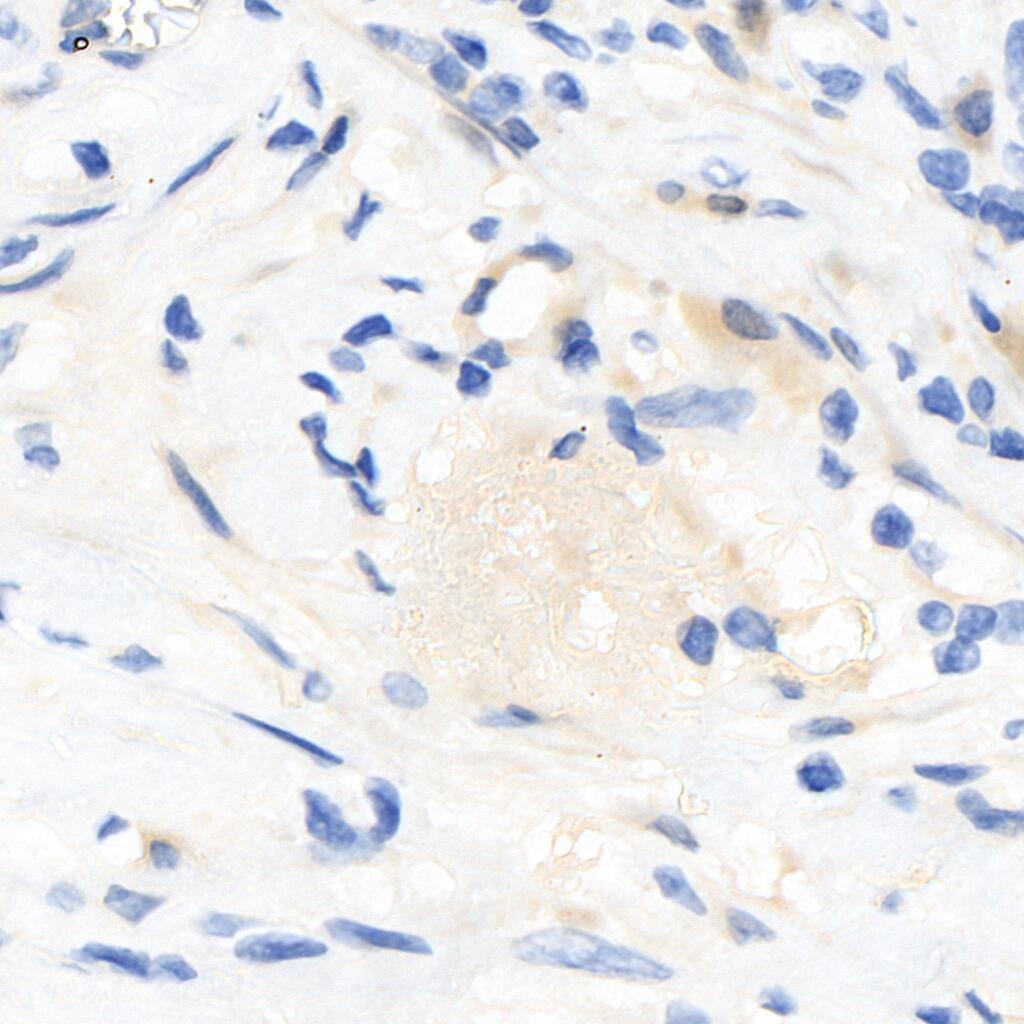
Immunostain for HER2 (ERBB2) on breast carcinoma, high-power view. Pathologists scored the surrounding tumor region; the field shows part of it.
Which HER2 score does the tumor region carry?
The region scores 0, which is negative. A patient's HER2 score is read over the whole tumor, not one field.